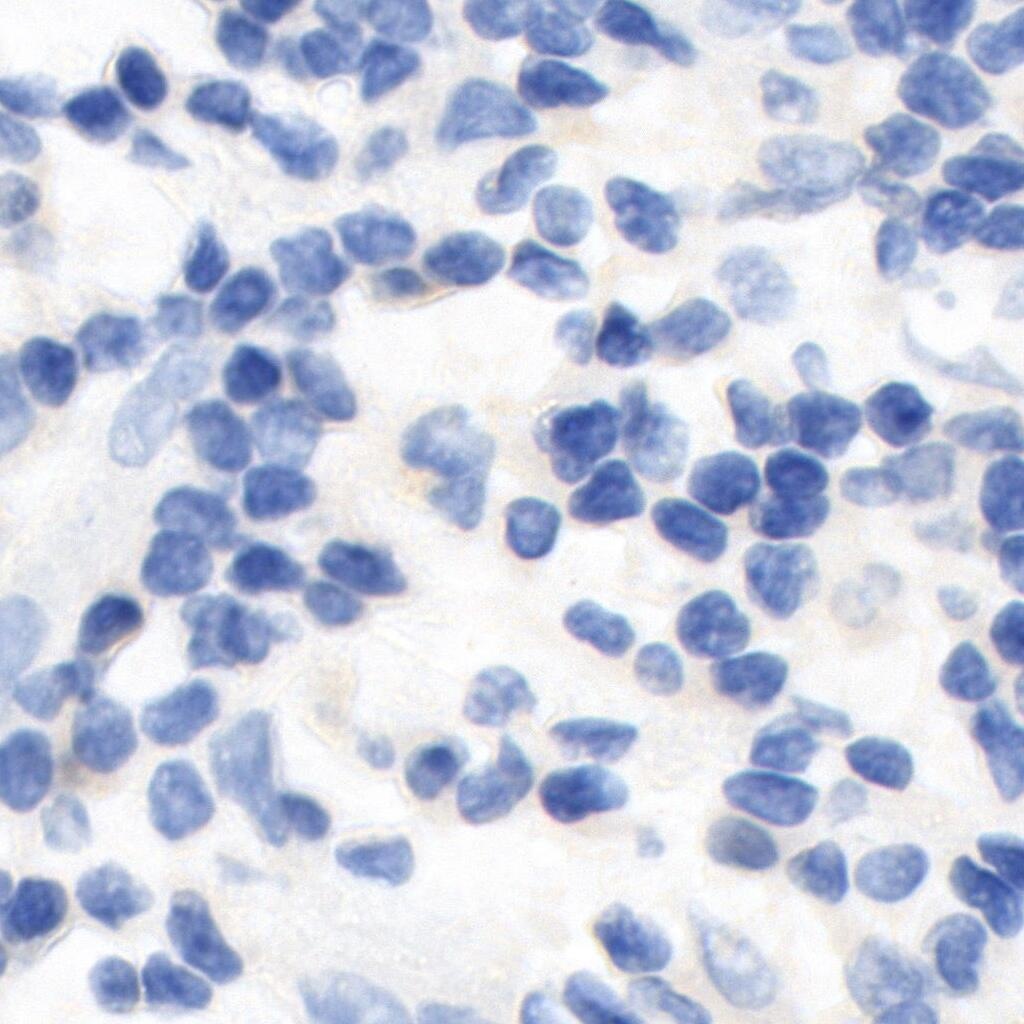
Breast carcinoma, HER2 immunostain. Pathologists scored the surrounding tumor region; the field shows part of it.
The region scores 0, which is negative.